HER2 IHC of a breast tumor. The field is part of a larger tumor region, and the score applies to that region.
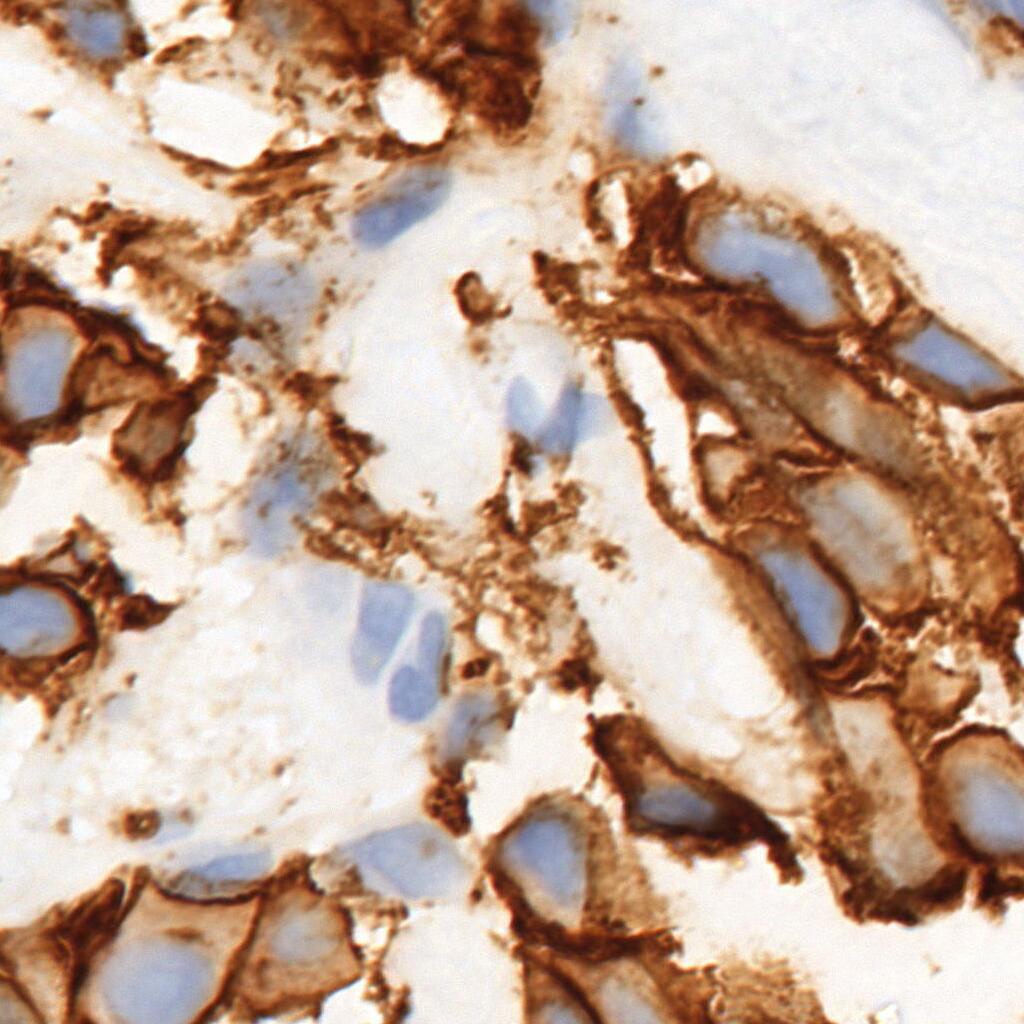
HER2 score of the region: 3+
Interpretation: positive